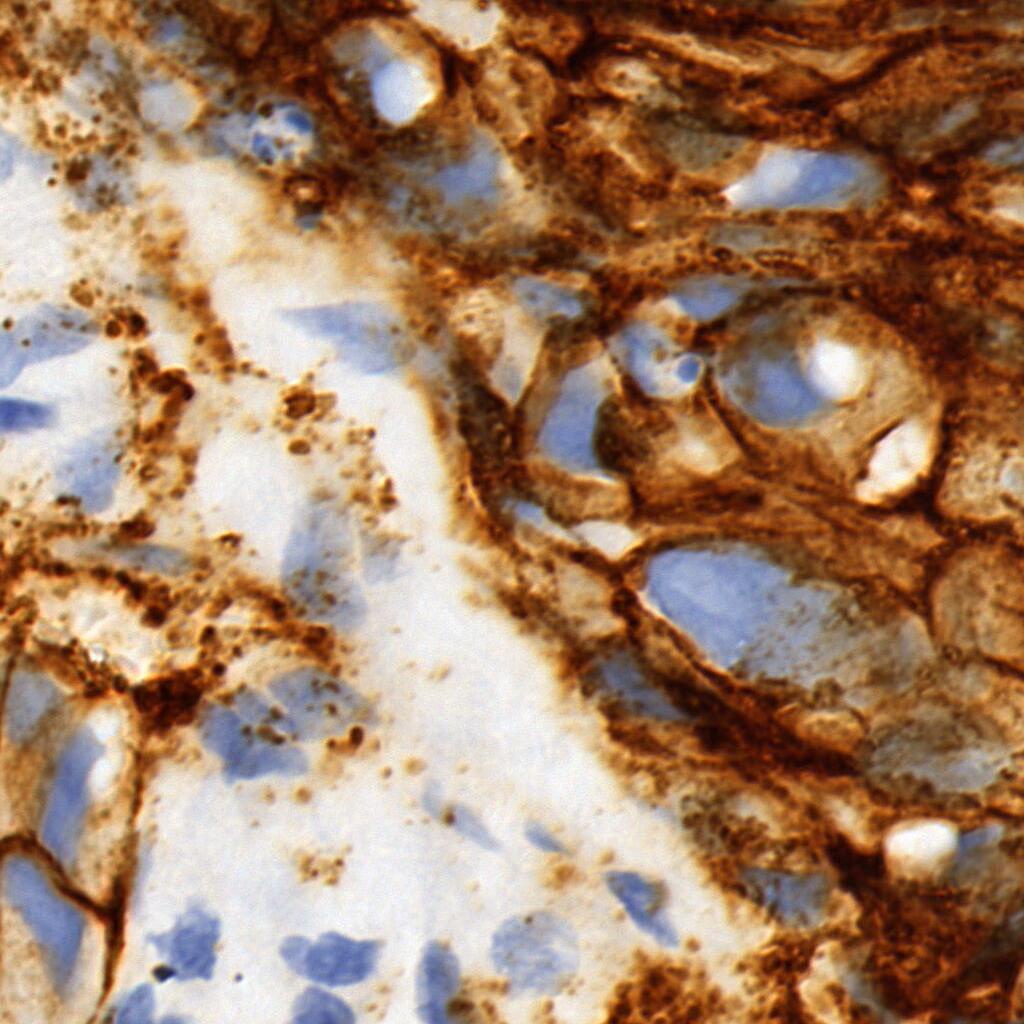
HER2 immunohistochemistry of breast cancer at high magnification.
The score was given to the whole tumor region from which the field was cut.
IHC score of the tumor region: 3+, positive.